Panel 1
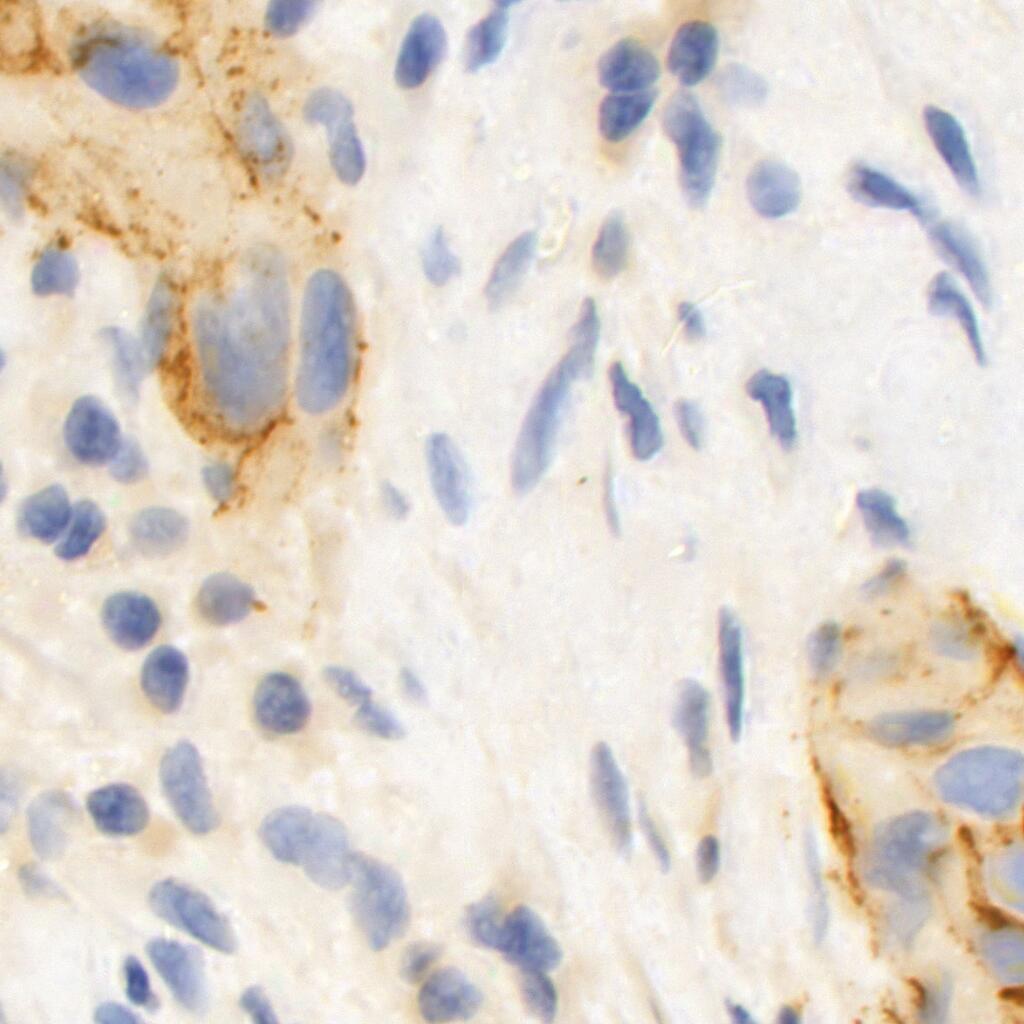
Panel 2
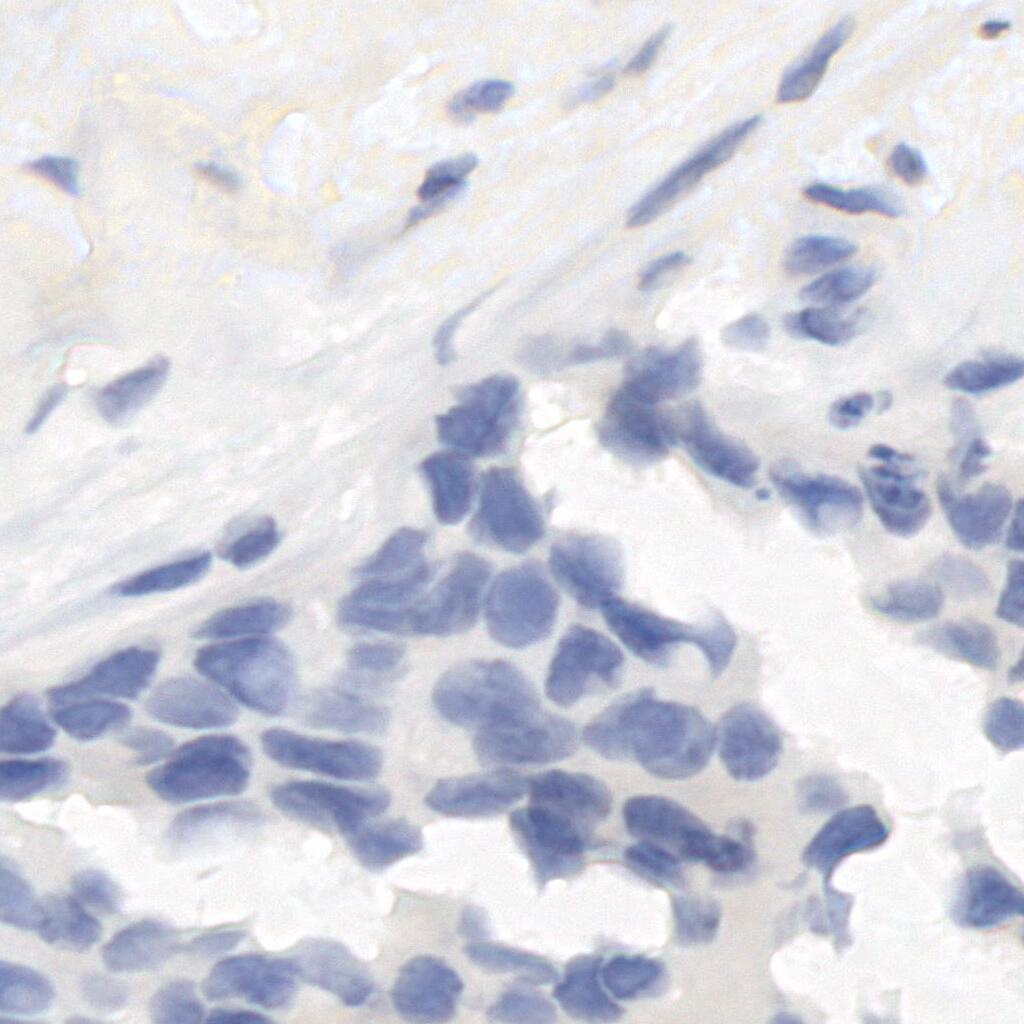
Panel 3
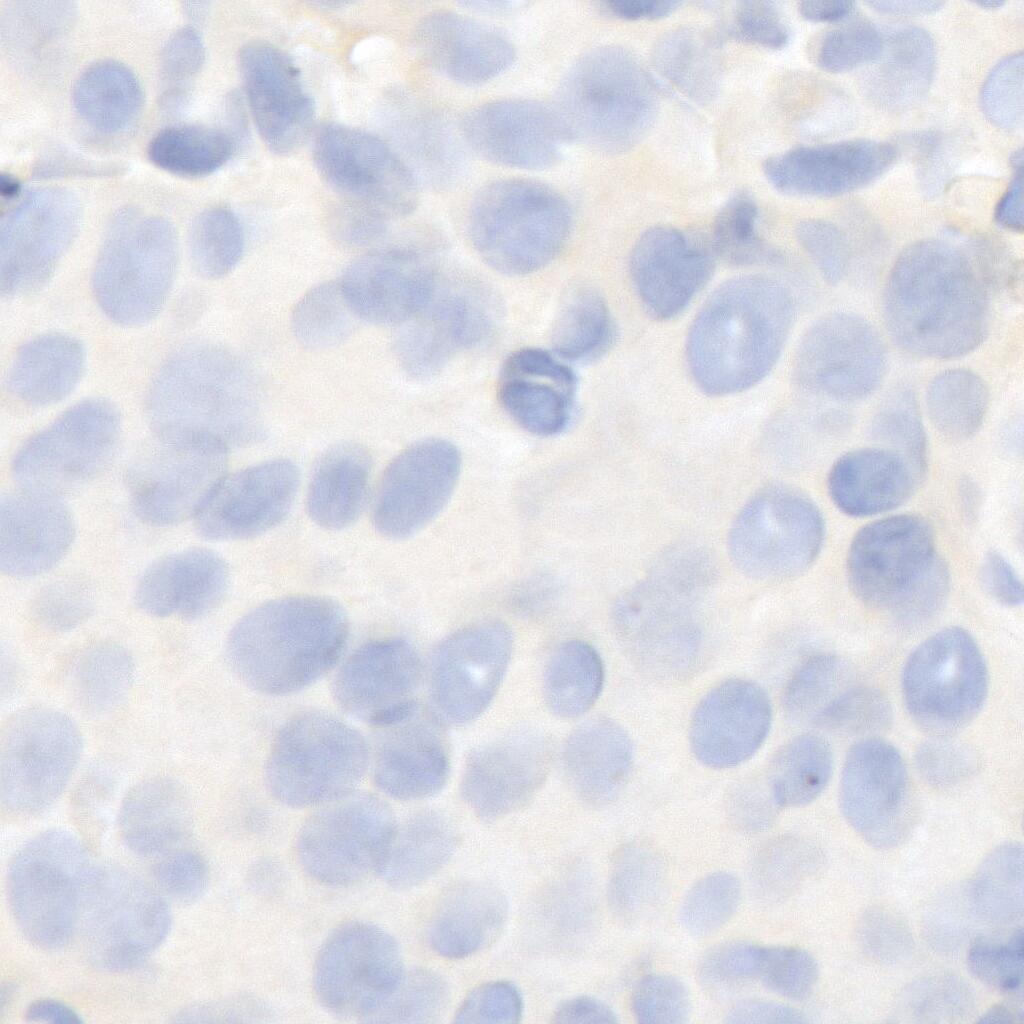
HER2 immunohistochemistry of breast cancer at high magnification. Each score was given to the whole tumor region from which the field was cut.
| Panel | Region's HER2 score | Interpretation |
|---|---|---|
| 1 | 1+ | negative |
| 2 | 0 | negative |
| 3 | 0 | negative |